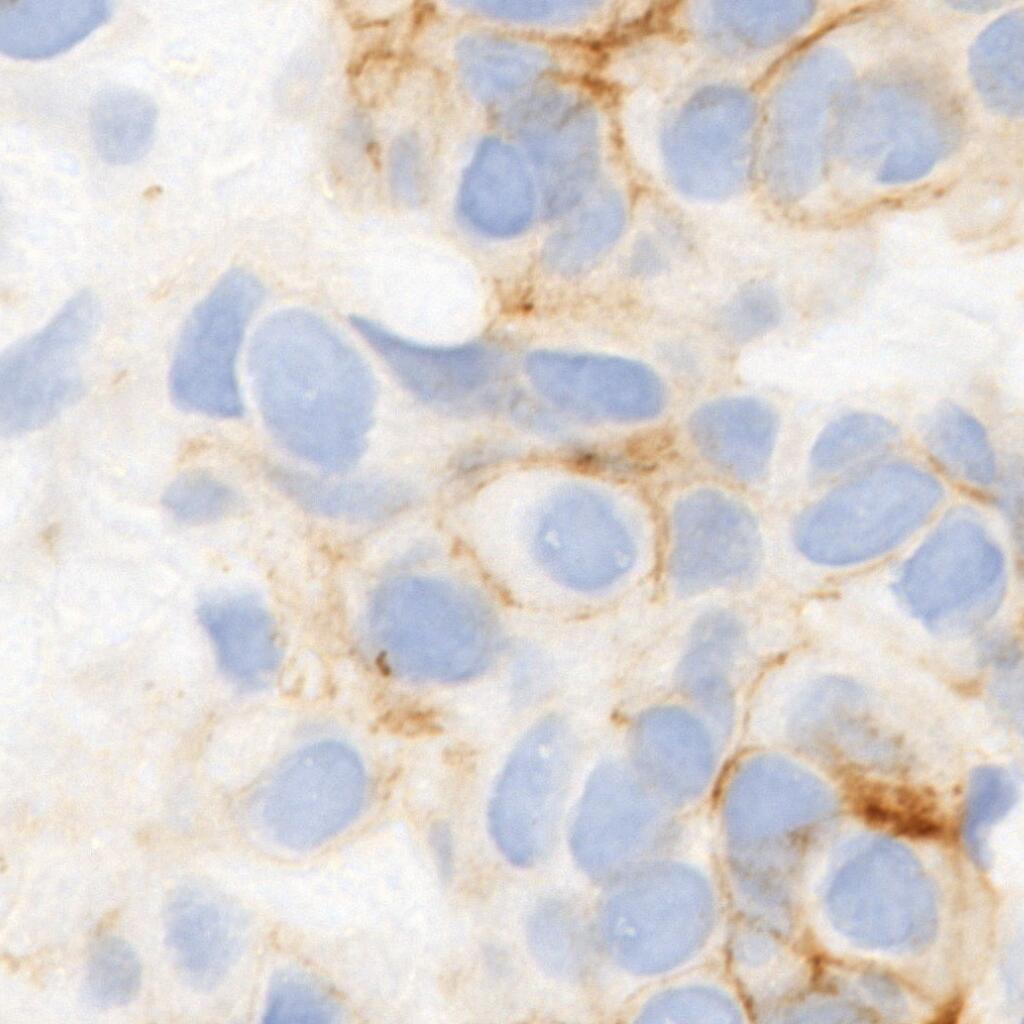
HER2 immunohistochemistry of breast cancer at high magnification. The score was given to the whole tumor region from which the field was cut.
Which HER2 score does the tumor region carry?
The region is negative for HER2 by immunohistochemistry (score 1+).